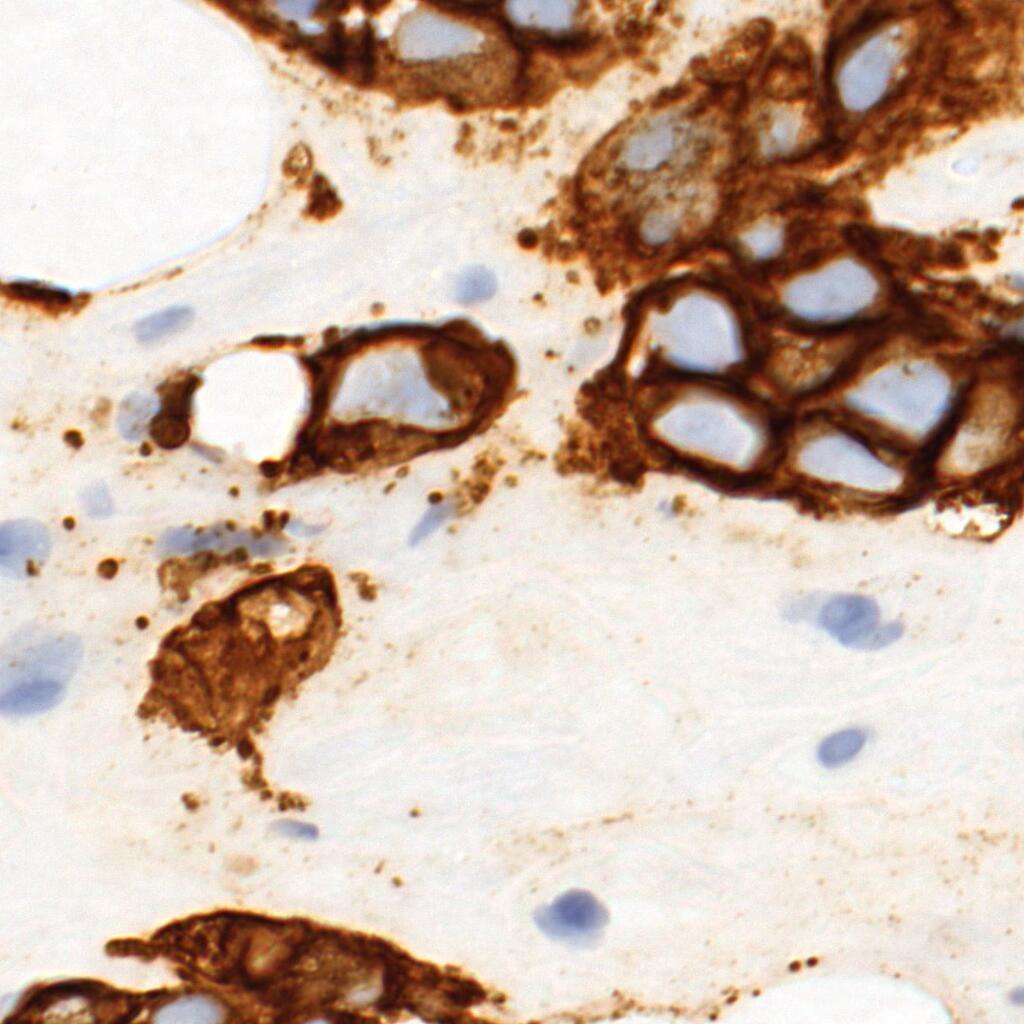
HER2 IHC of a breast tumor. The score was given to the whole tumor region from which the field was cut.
HER2 score of the region: 3+, positive. This score means strong, complete circumferential membrane staining in more than 10% of tumor cells.